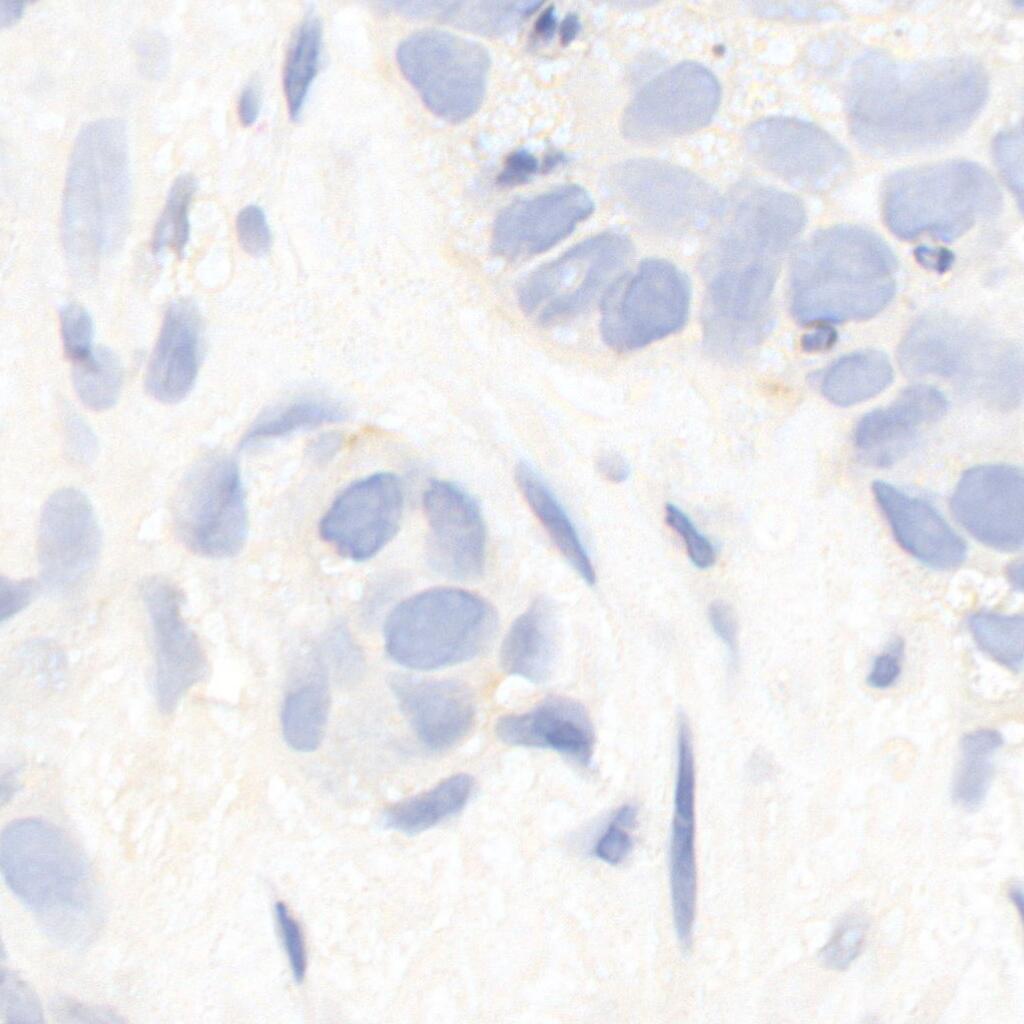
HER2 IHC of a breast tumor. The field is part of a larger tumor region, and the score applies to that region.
Region's HER2 IHC score: 0
Interpretation: negative